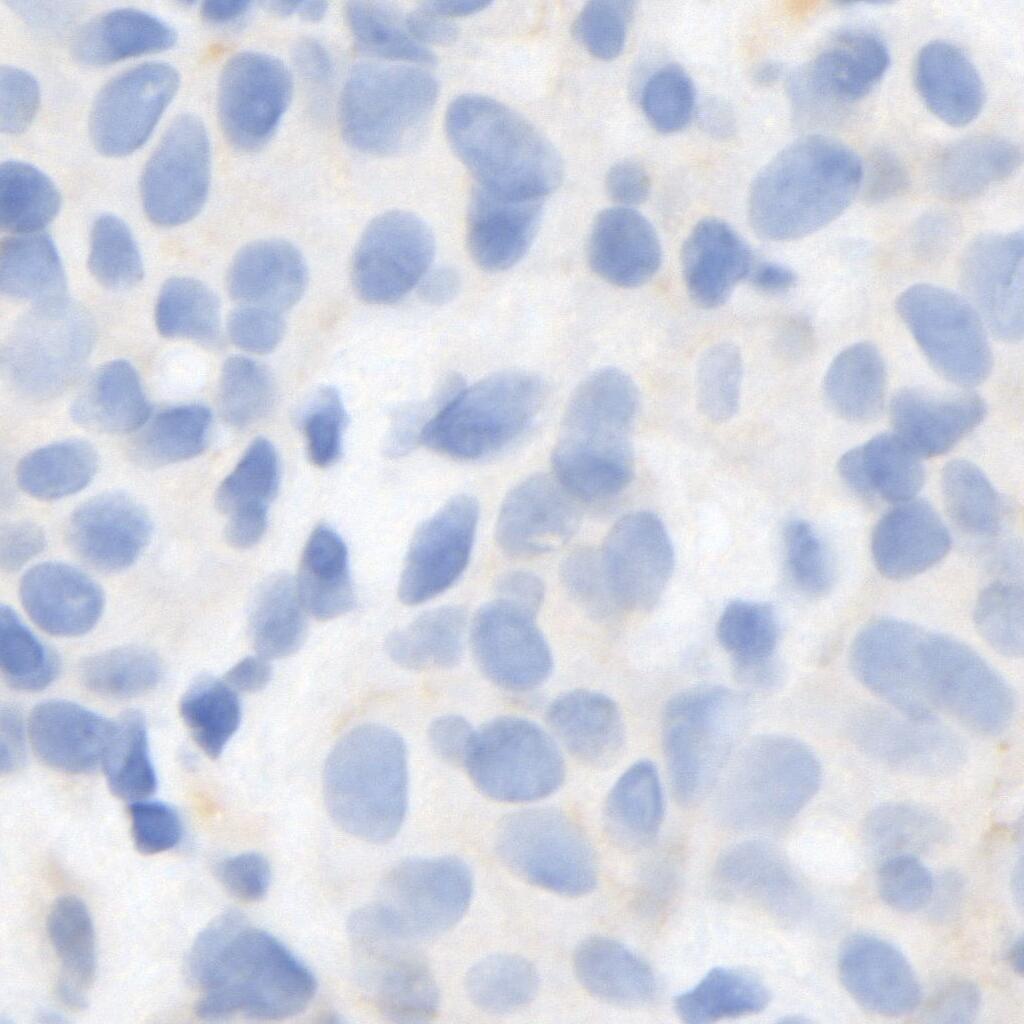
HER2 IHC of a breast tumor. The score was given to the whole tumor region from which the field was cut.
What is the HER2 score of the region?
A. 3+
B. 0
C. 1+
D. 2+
B. 0